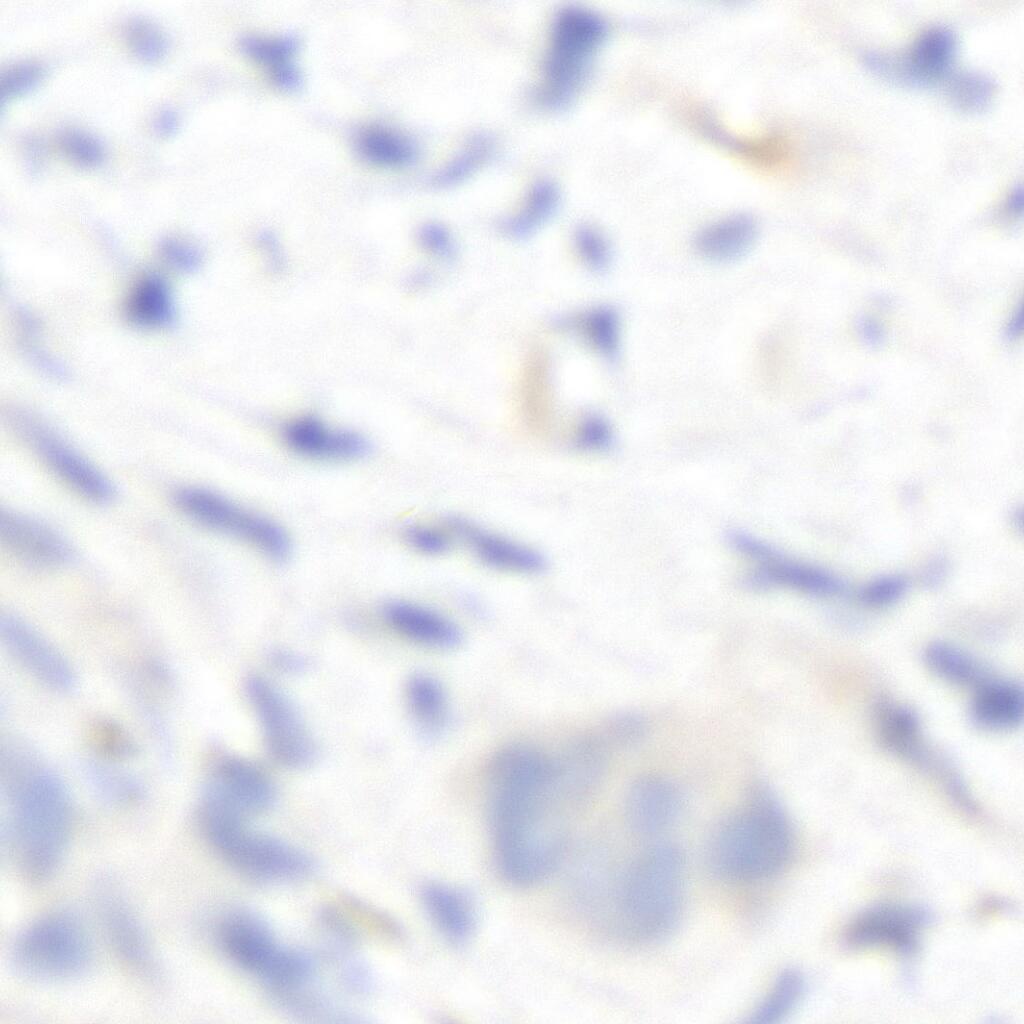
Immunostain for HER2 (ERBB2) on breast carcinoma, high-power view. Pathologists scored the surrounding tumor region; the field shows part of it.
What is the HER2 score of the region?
IHC score of the tumor region: 0 (negative).